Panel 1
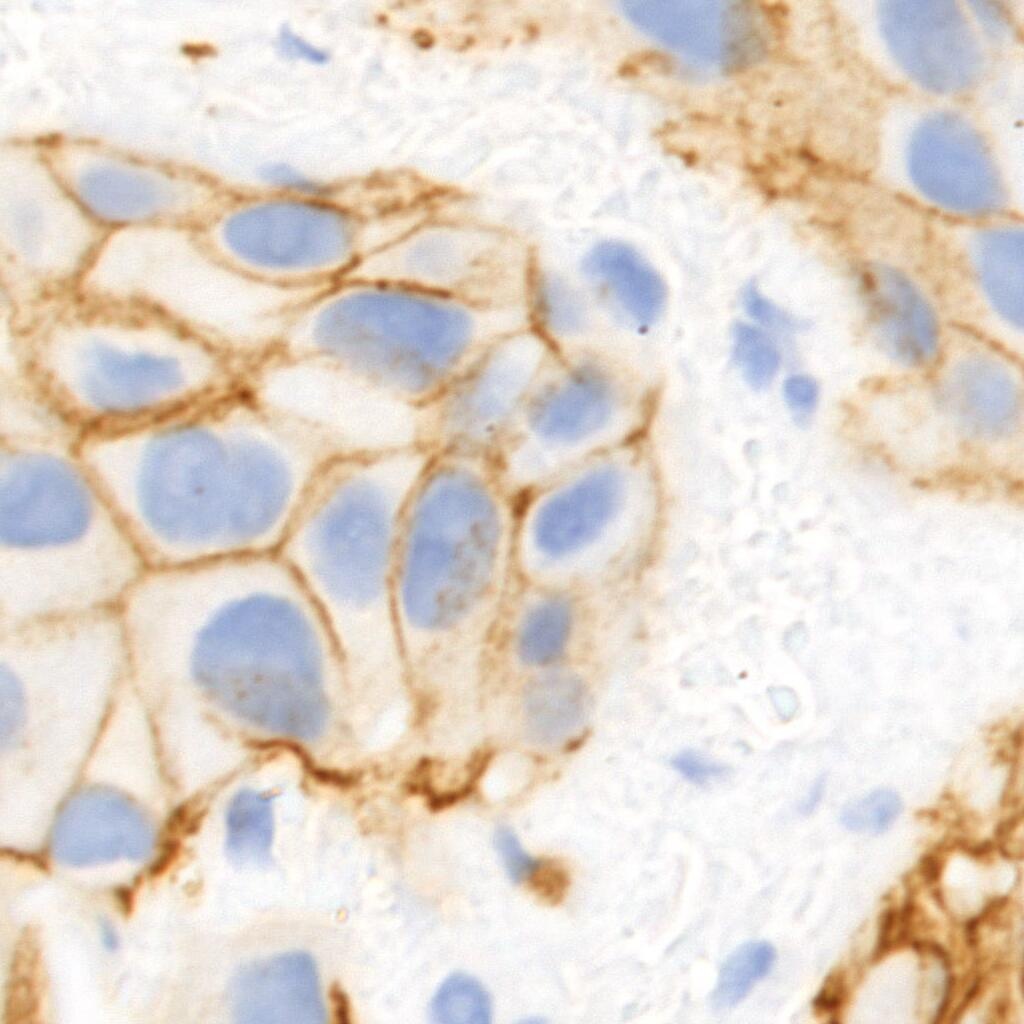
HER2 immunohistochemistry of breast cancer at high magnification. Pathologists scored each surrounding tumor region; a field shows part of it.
Region's HER2 IHC score: 2+, equivocal. This score means weak to moderate circumferential membrane staining in over 10% of tumor cells.
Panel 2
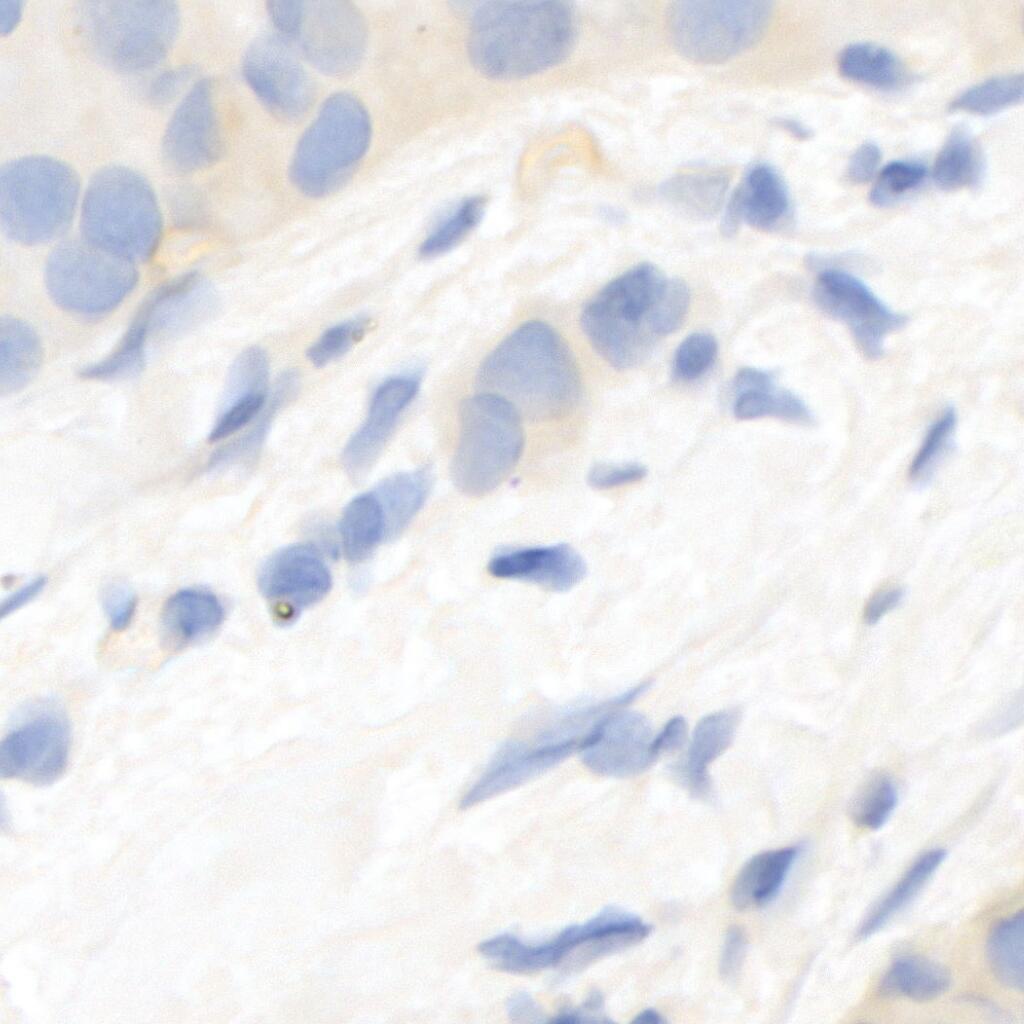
The region is negative for HER2 by immunohistochemistry (score 0).
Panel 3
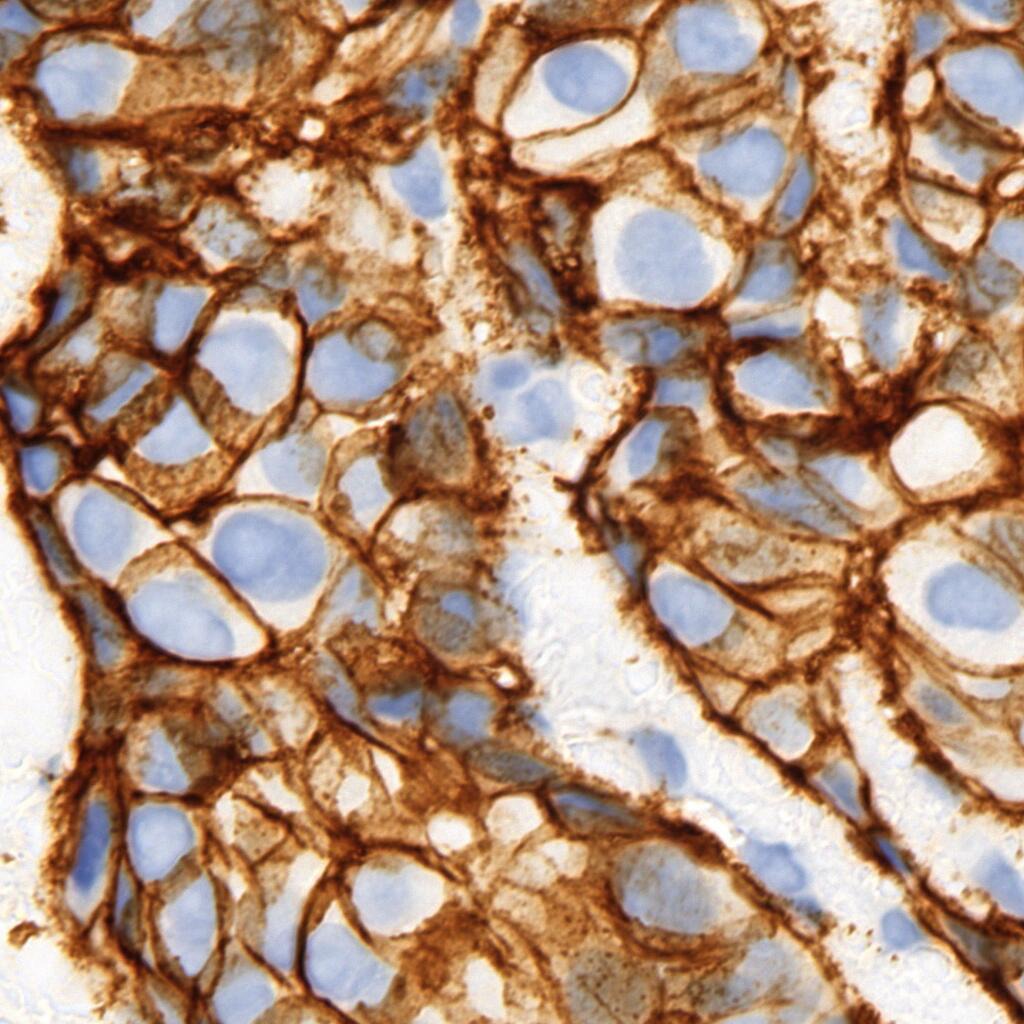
The region scores 3+, a score defined as intense, complete circumferential membrane staining in over 10% of tumor cells. The result is positive.